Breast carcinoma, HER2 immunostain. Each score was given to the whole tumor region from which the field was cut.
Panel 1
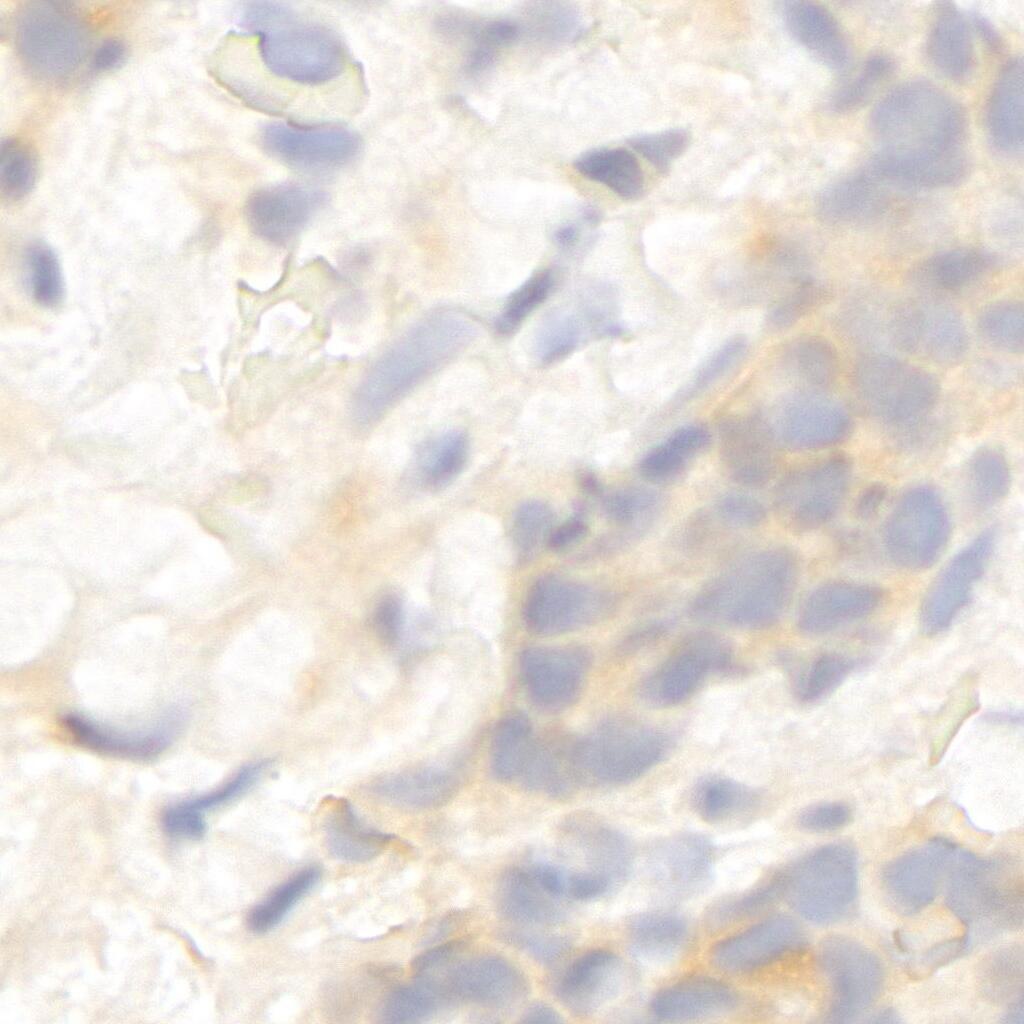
Region's HER2 IHC score: 0
Interpretation: negative
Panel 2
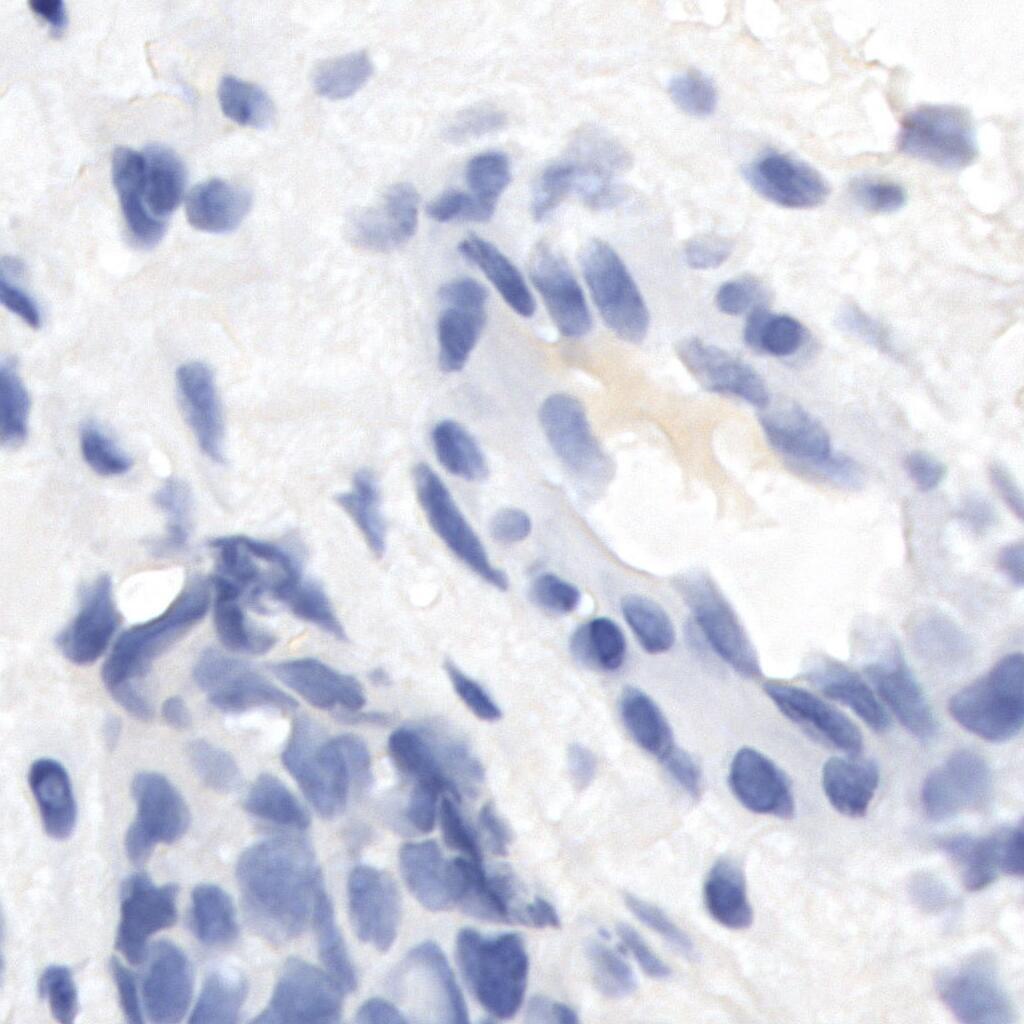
HER2 score of the region: 0
Interpretation: negative
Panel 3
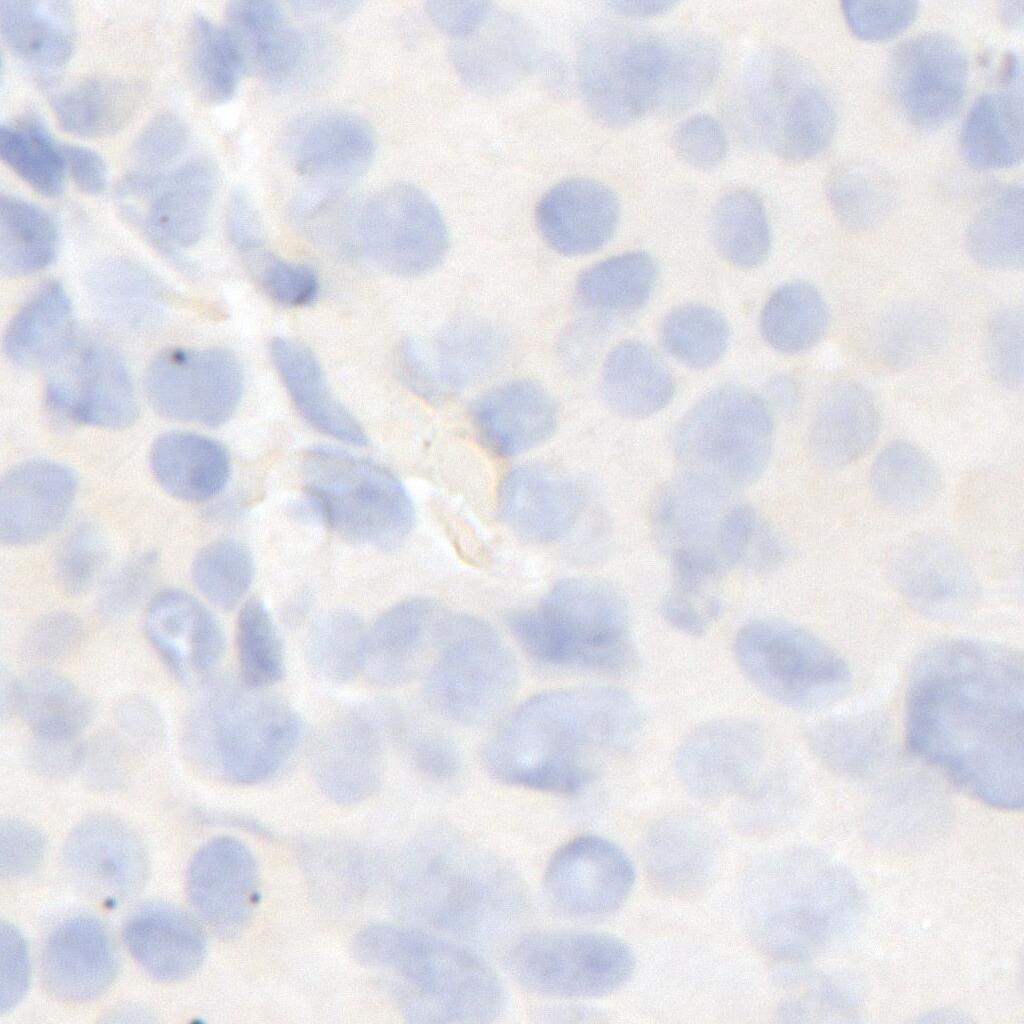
Region's HER2 IHC score: 0
Interpretation: negative